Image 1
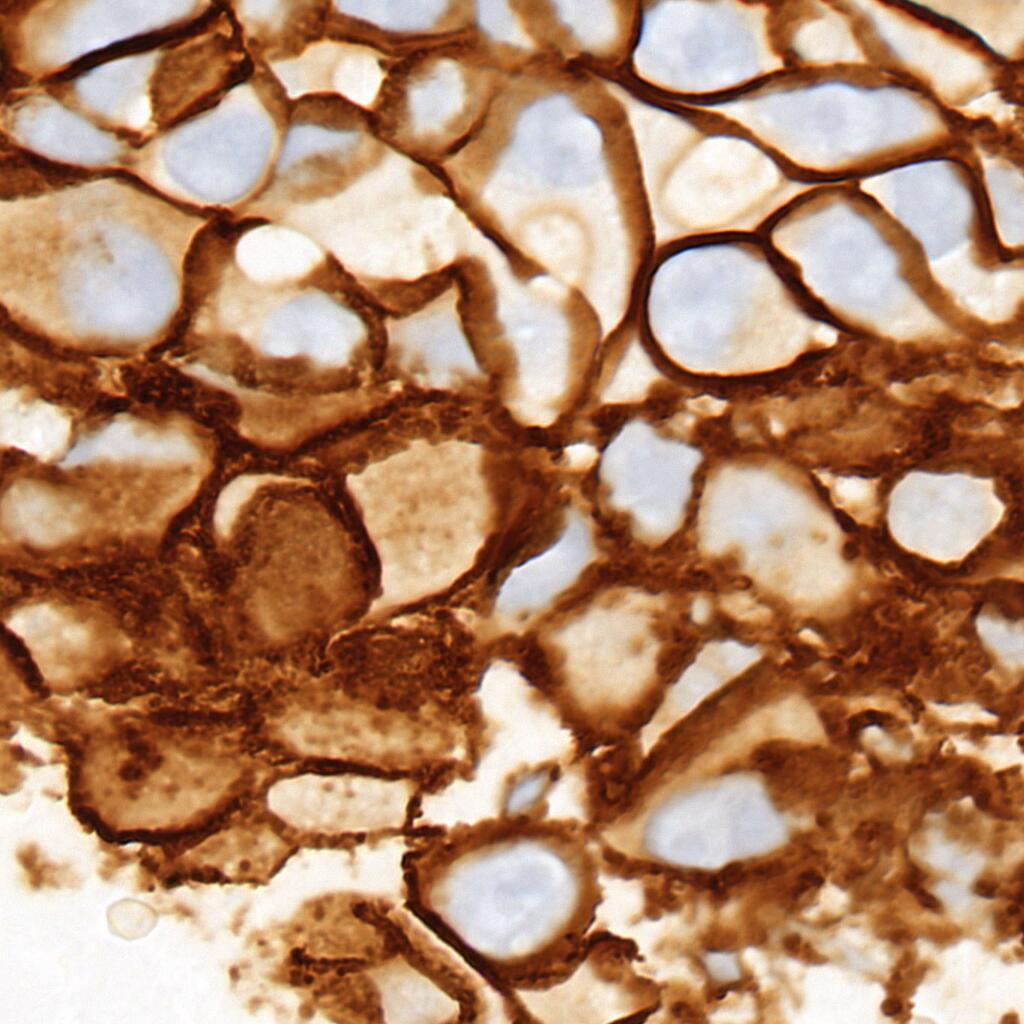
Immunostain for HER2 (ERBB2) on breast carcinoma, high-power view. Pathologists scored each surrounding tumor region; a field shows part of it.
IHC score of the tumor region: 3+, positive. A patient's HER2 score is read over the whole tumor, not one field.
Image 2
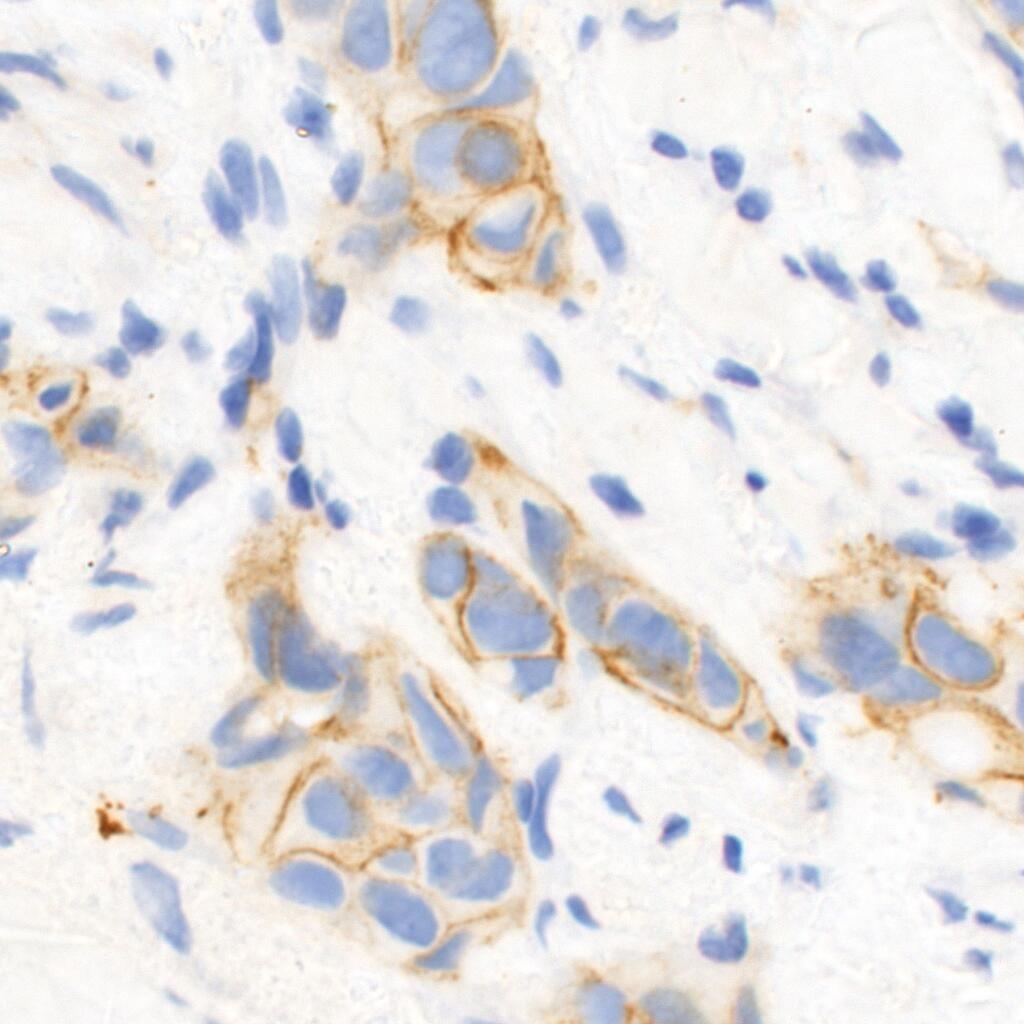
HER2 score of the region: 2+, equivocal. This score means weak to moderate circumferential membrane staining in over 10% of tumor cells.